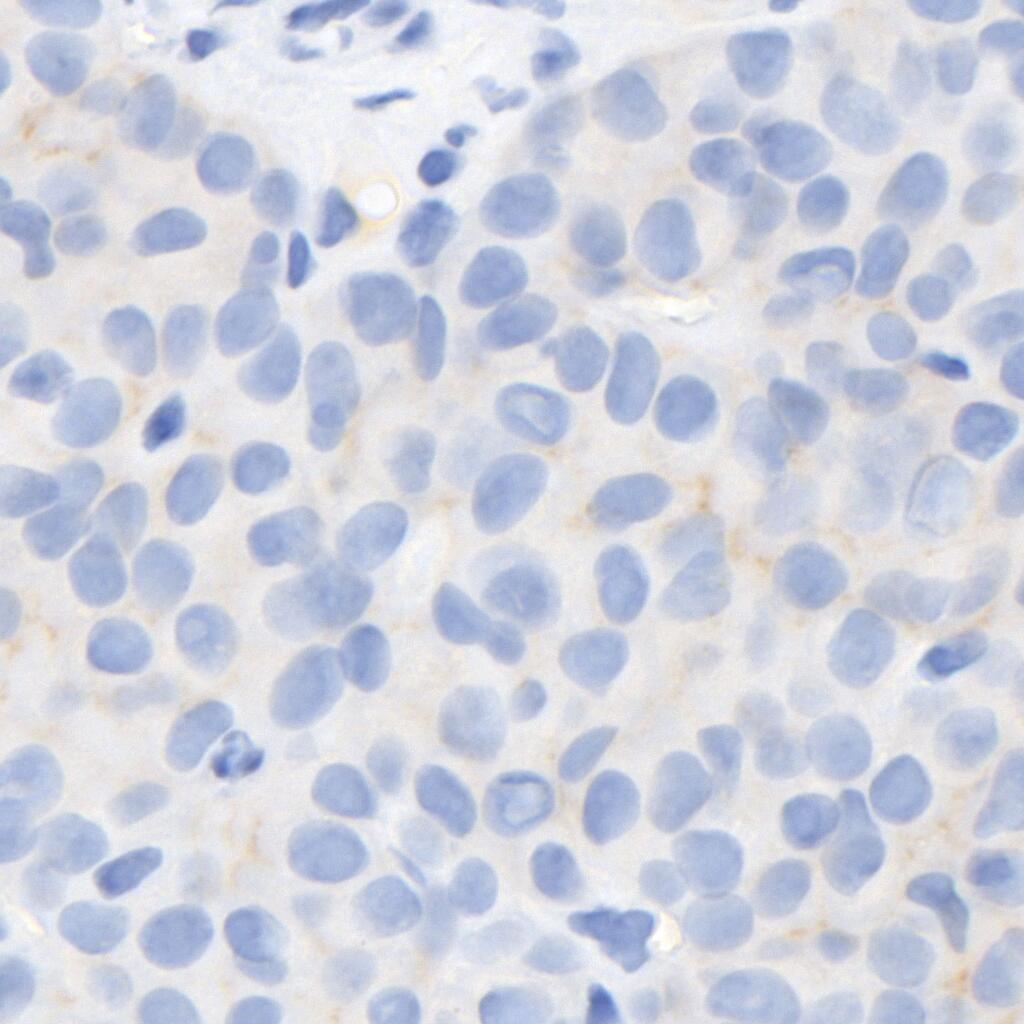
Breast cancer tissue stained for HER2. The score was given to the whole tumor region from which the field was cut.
Region's HER2 IHC score: 0
Interpretation: negative